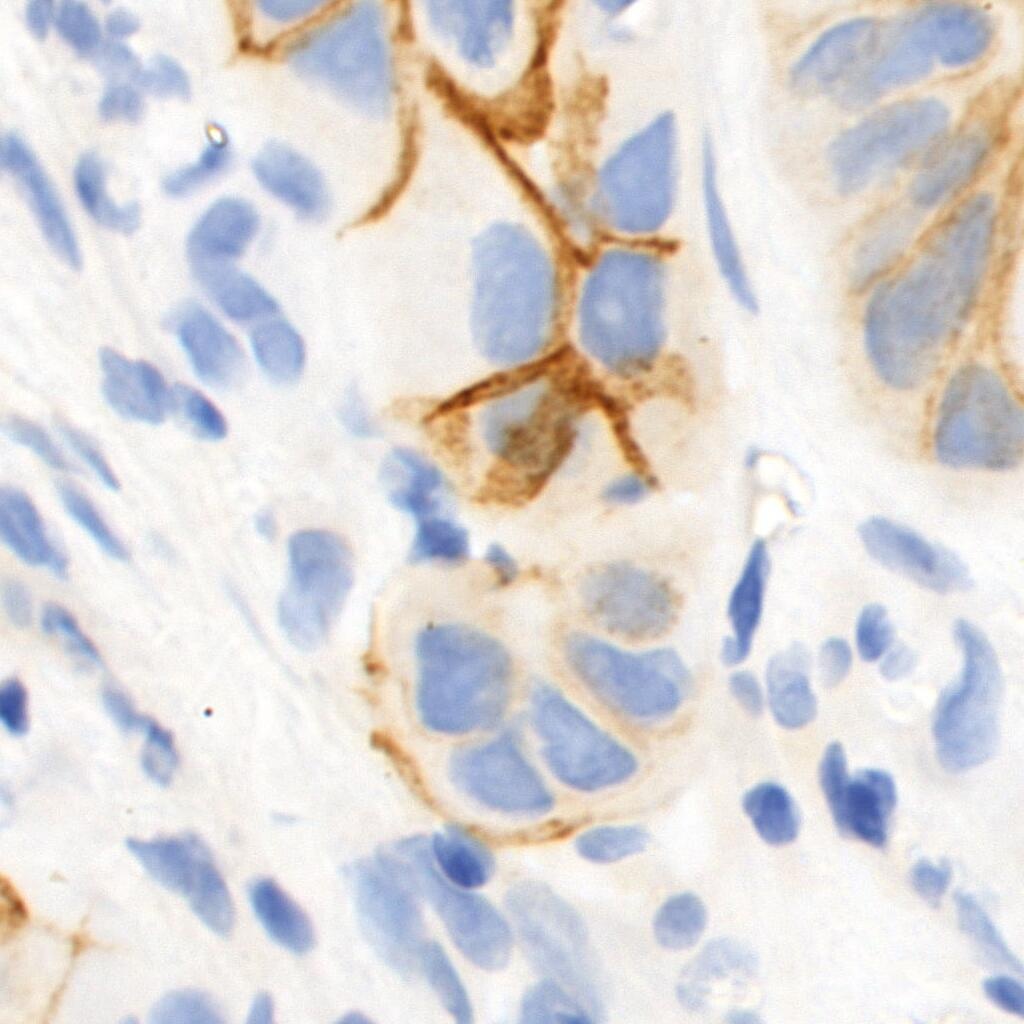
HER2 IHC of a breast tumor.
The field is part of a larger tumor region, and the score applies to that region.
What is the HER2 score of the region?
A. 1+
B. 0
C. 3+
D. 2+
D. 2+